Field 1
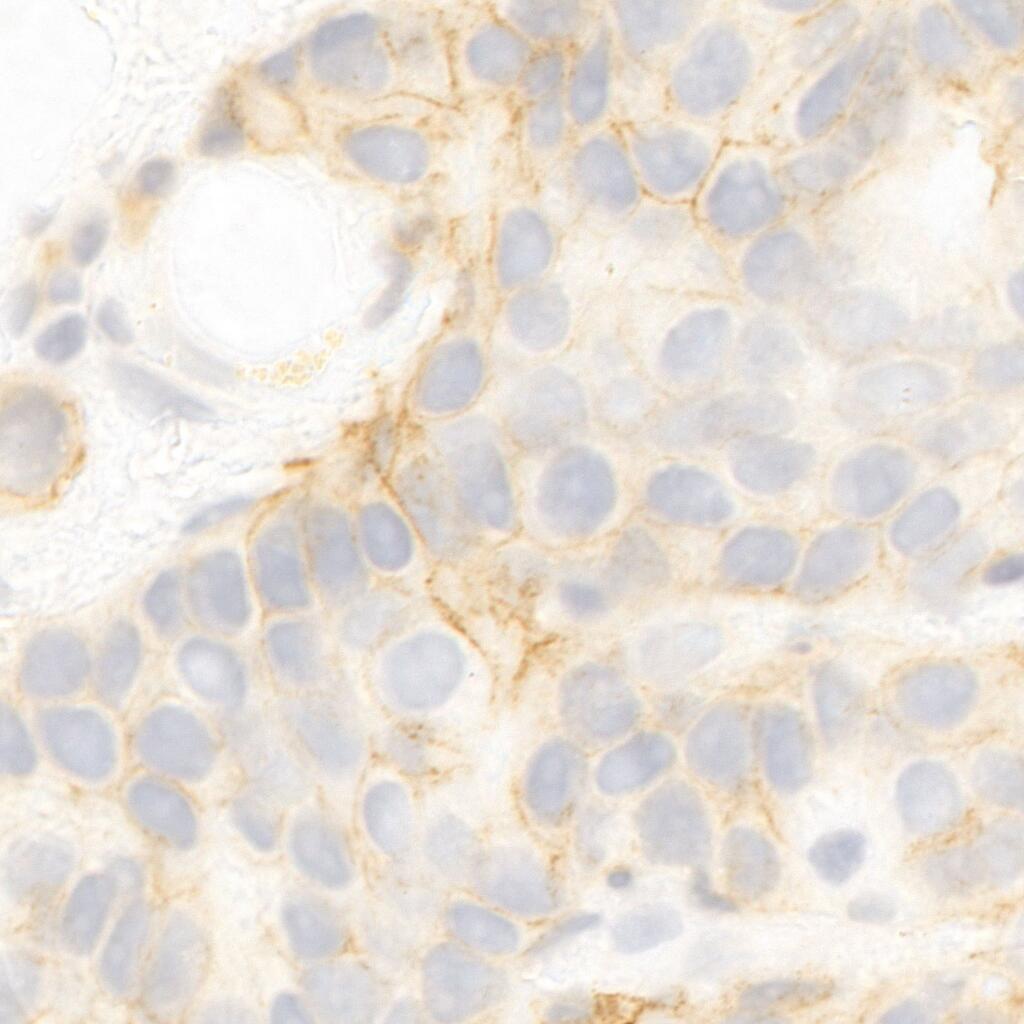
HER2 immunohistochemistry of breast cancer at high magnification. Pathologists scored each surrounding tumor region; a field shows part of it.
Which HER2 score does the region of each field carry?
The region scores 1+, which is negative.
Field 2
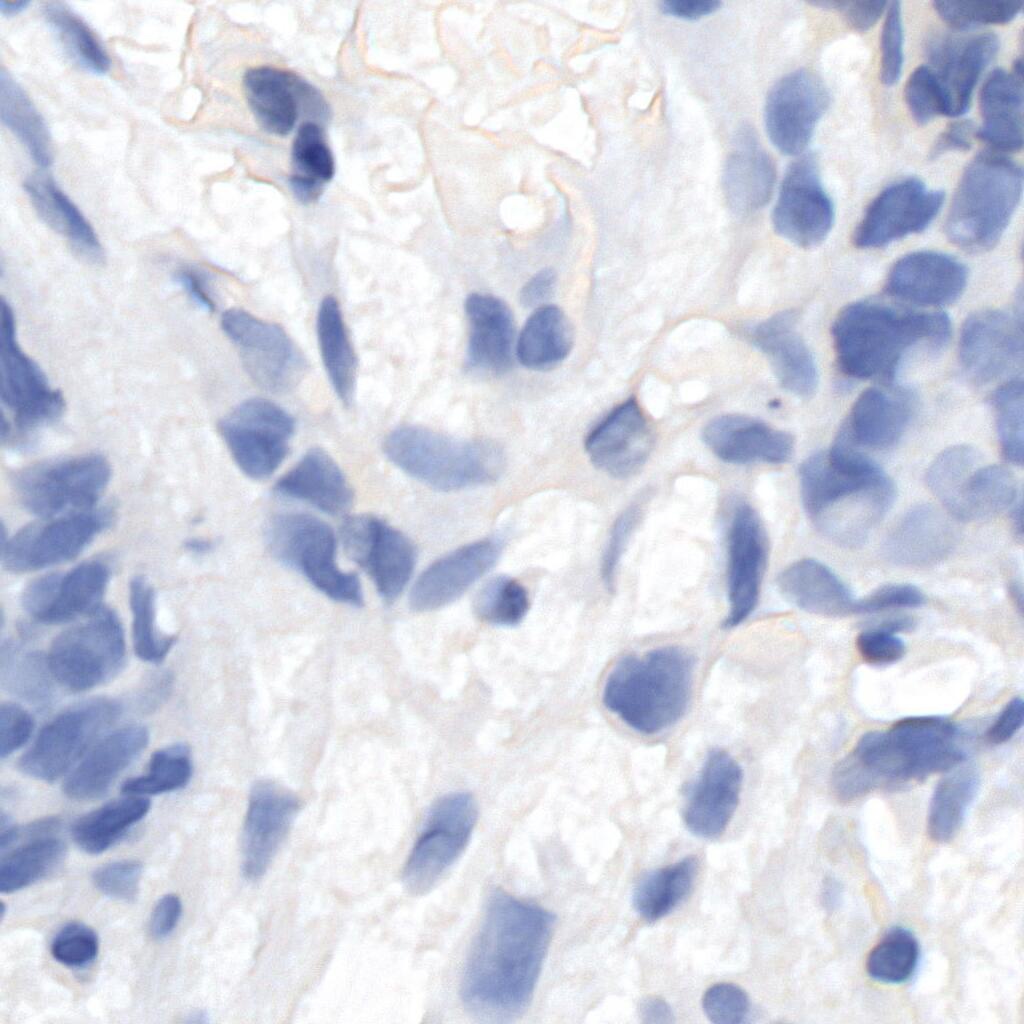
IHC score of the tumor region: 0 (negative).